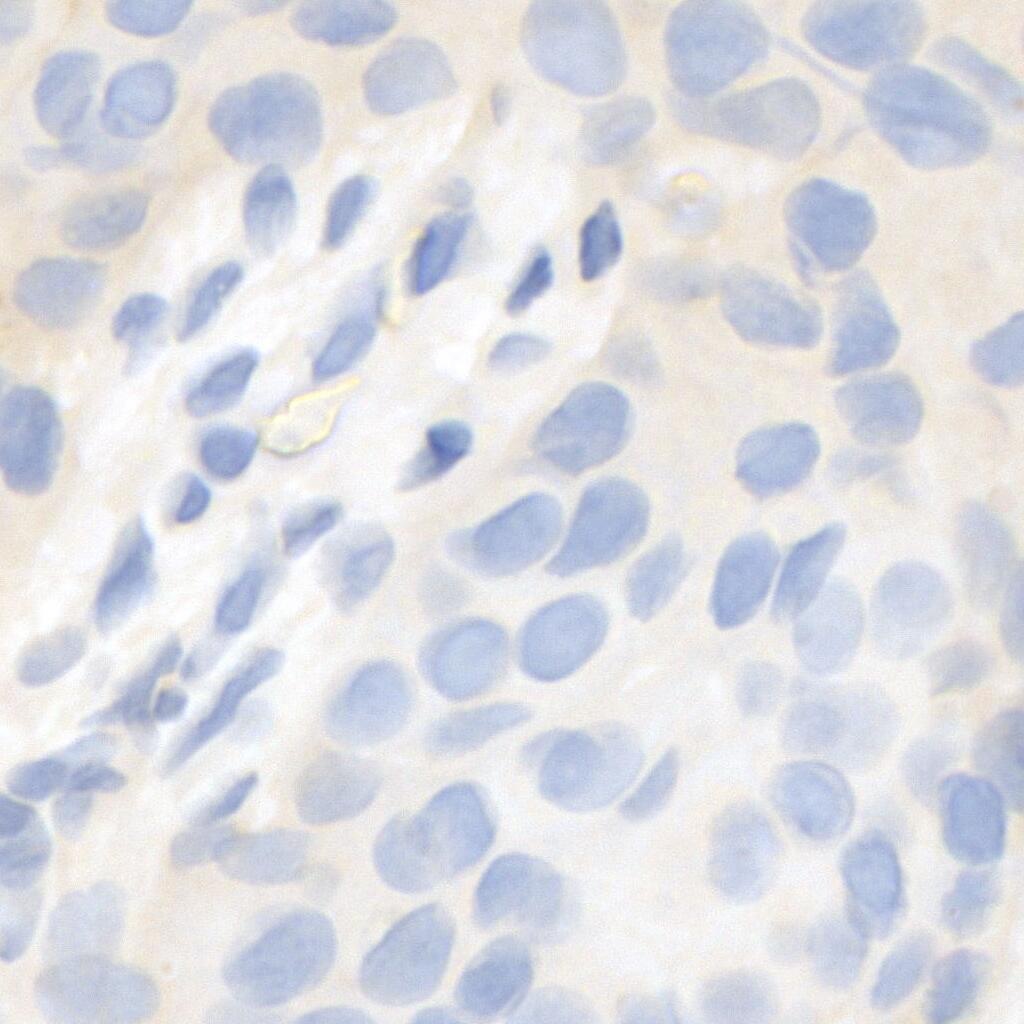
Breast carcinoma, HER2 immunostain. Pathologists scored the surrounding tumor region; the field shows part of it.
{"region_her2_score": "0", "interpretation": "negative"}